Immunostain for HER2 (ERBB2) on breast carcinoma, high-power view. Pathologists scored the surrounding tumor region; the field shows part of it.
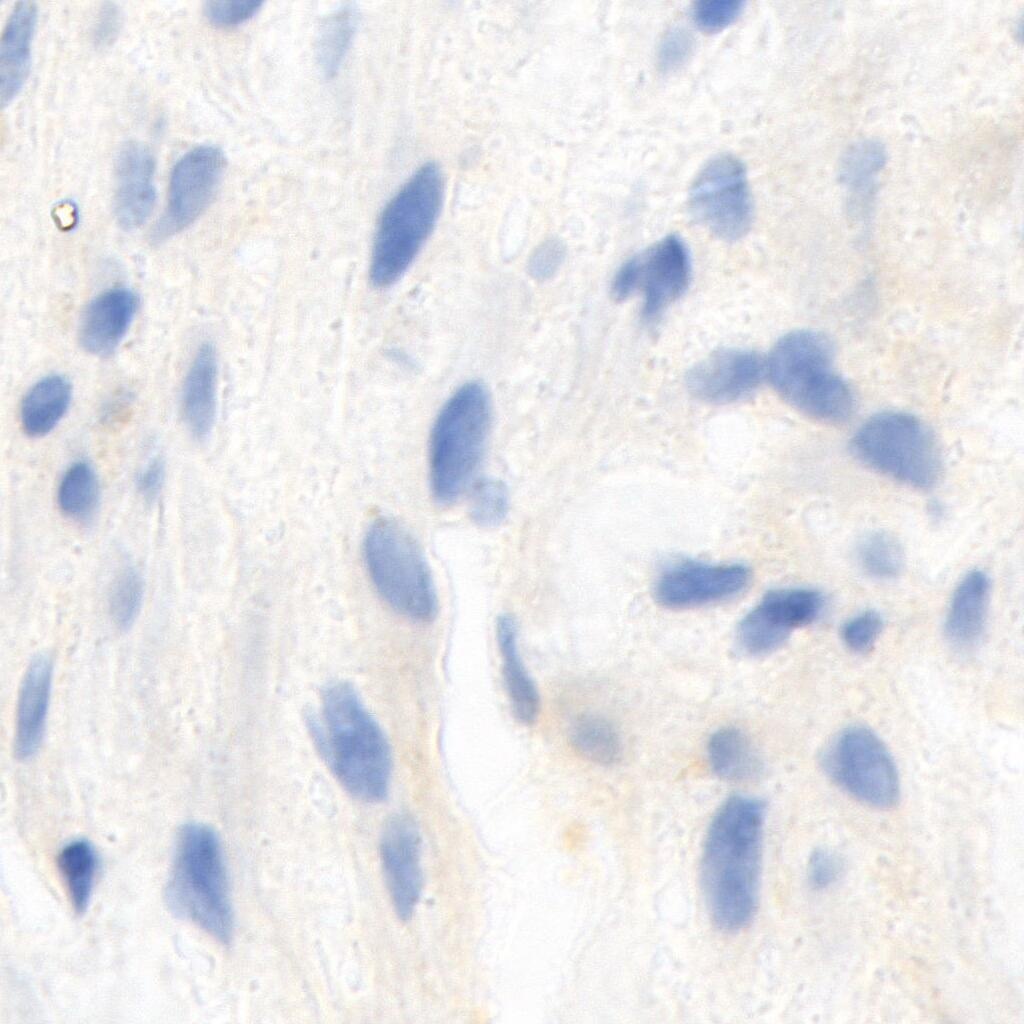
HER2 score of the region: 0 (negative).